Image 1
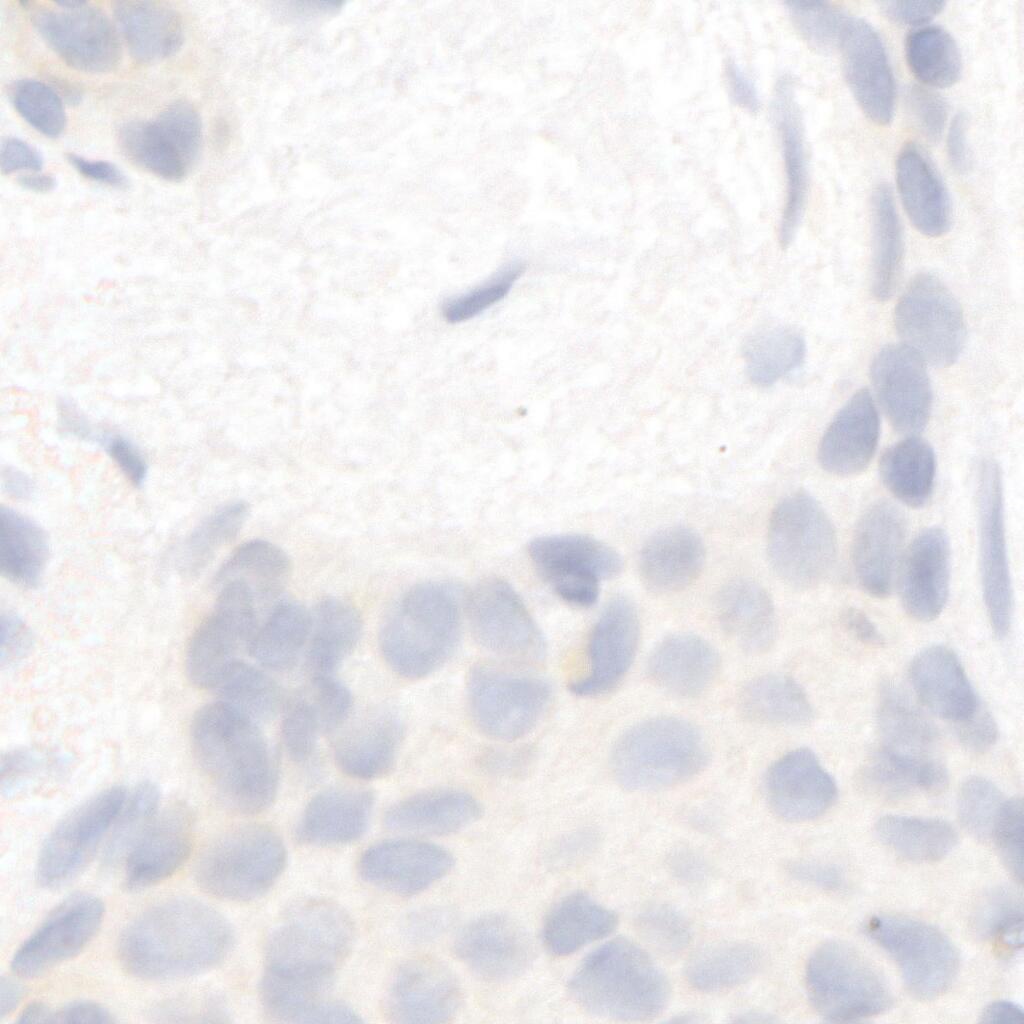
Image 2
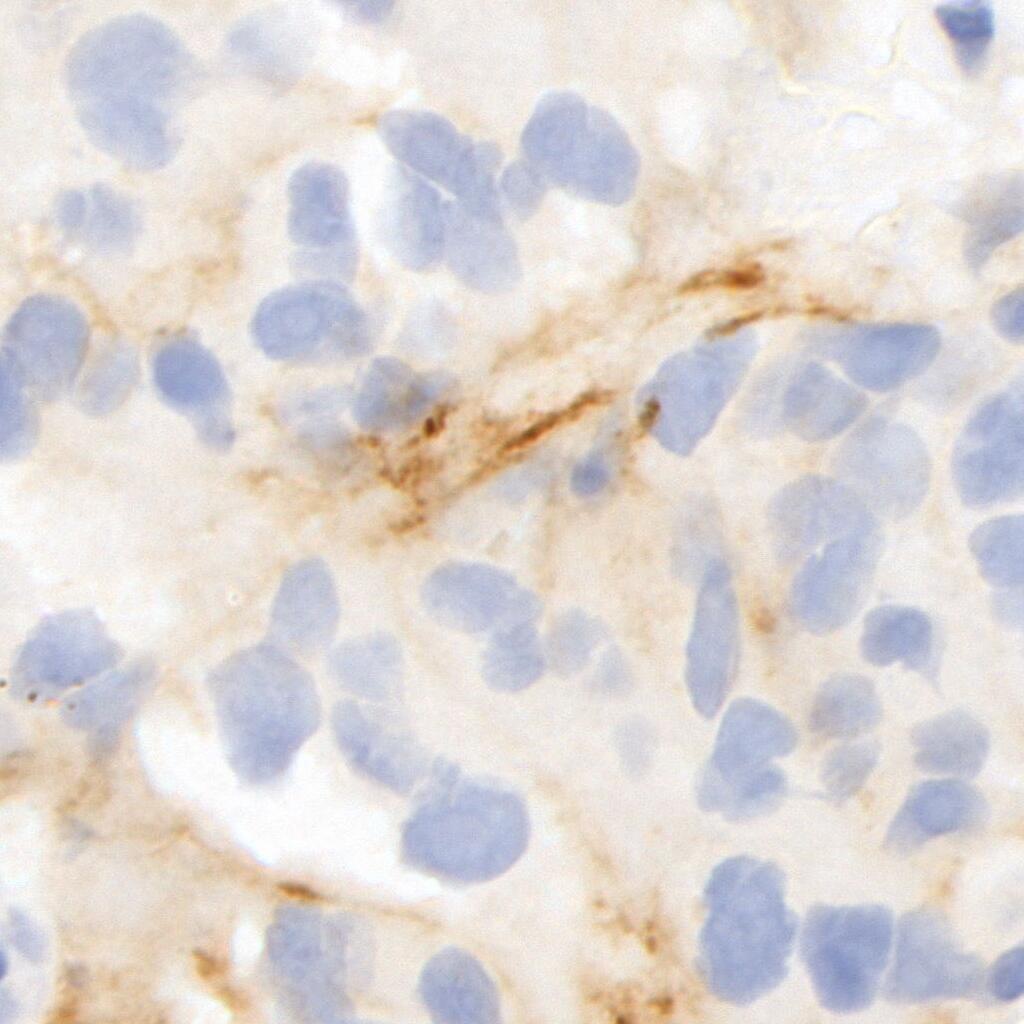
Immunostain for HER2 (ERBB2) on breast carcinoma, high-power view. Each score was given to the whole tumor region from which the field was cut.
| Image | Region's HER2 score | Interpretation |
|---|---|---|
| 1 | 0 | negative |
| 2 | 1+ | negative |